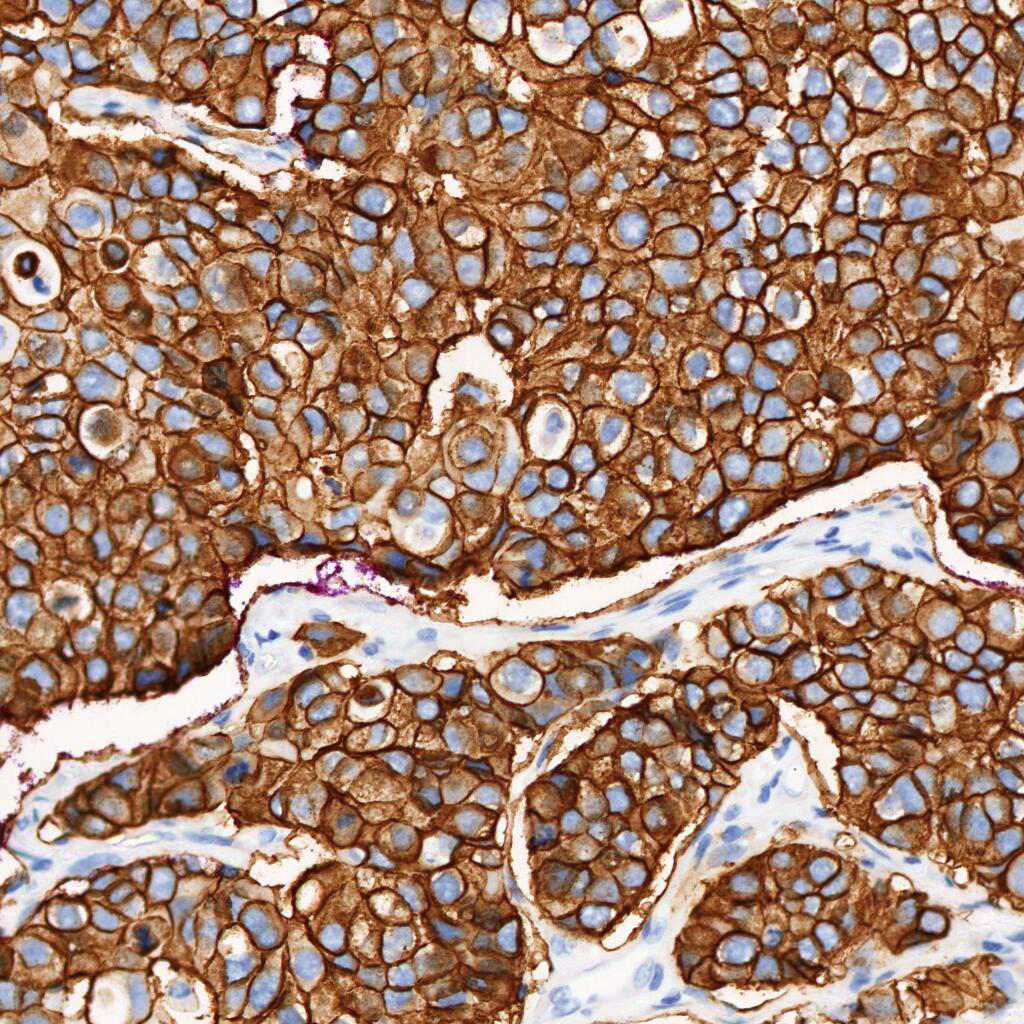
HER2 IHC of a breast tumor.
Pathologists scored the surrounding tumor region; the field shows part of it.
The region scores 3+, which is positive. A patient's HER2 score is read over the whole tumor, not one field.